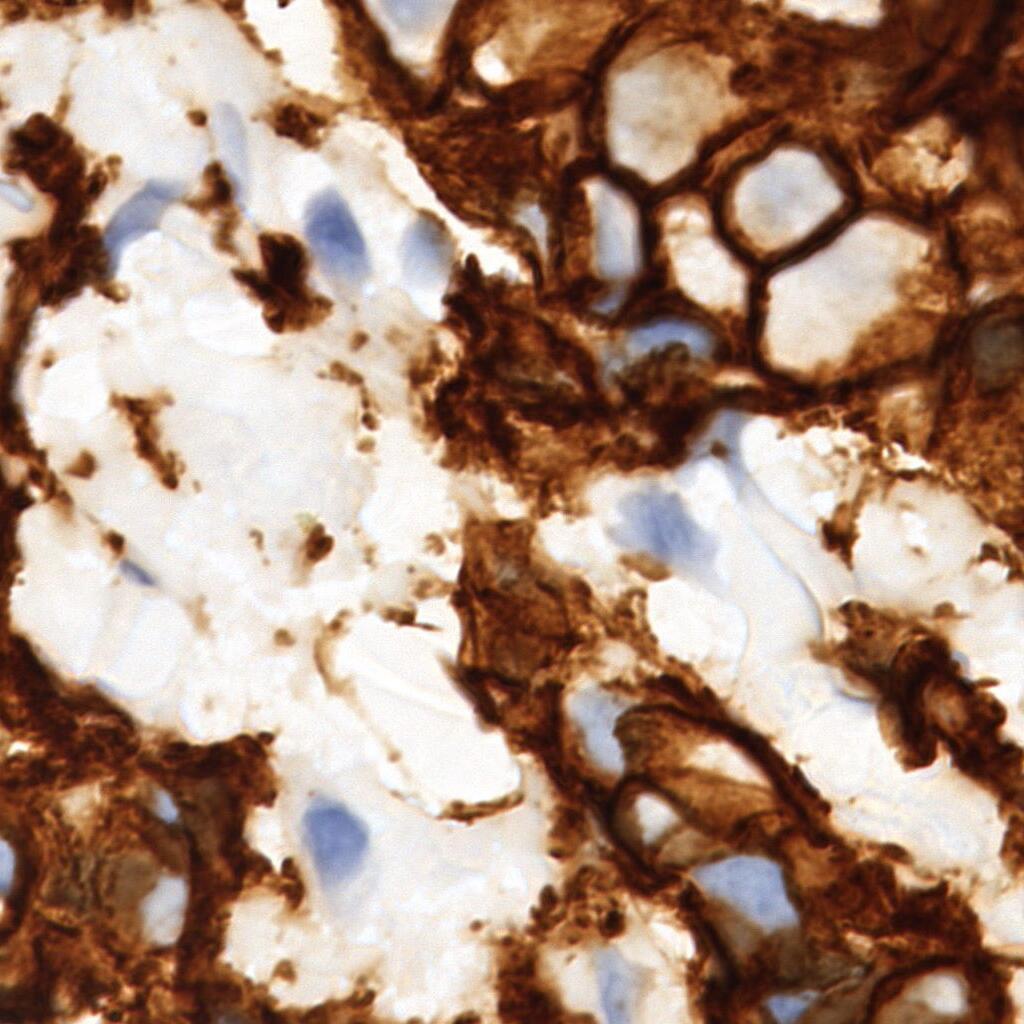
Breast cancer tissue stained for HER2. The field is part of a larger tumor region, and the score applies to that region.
{"region_her2_score": "3+", "interpretation": "positive"}